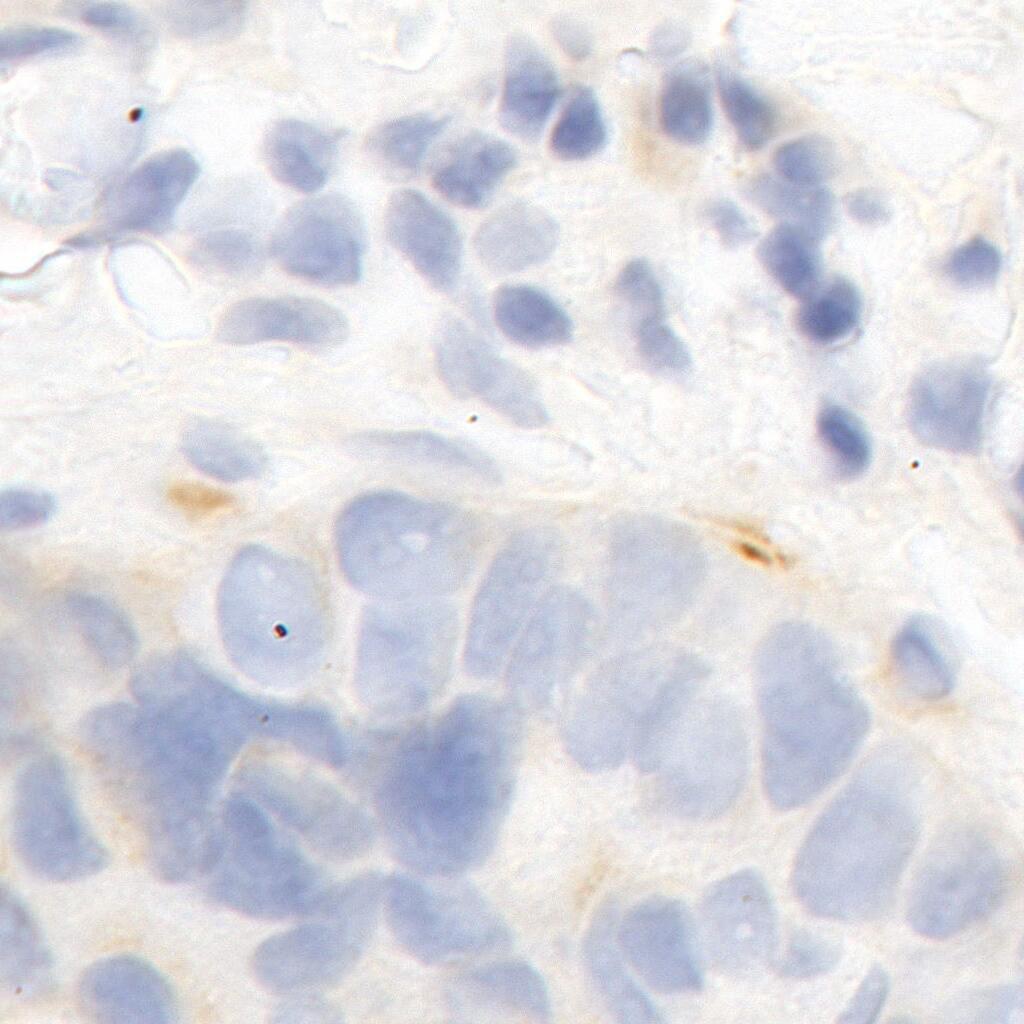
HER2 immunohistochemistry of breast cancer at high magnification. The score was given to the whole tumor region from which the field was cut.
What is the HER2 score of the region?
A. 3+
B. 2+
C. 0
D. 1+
C. 0